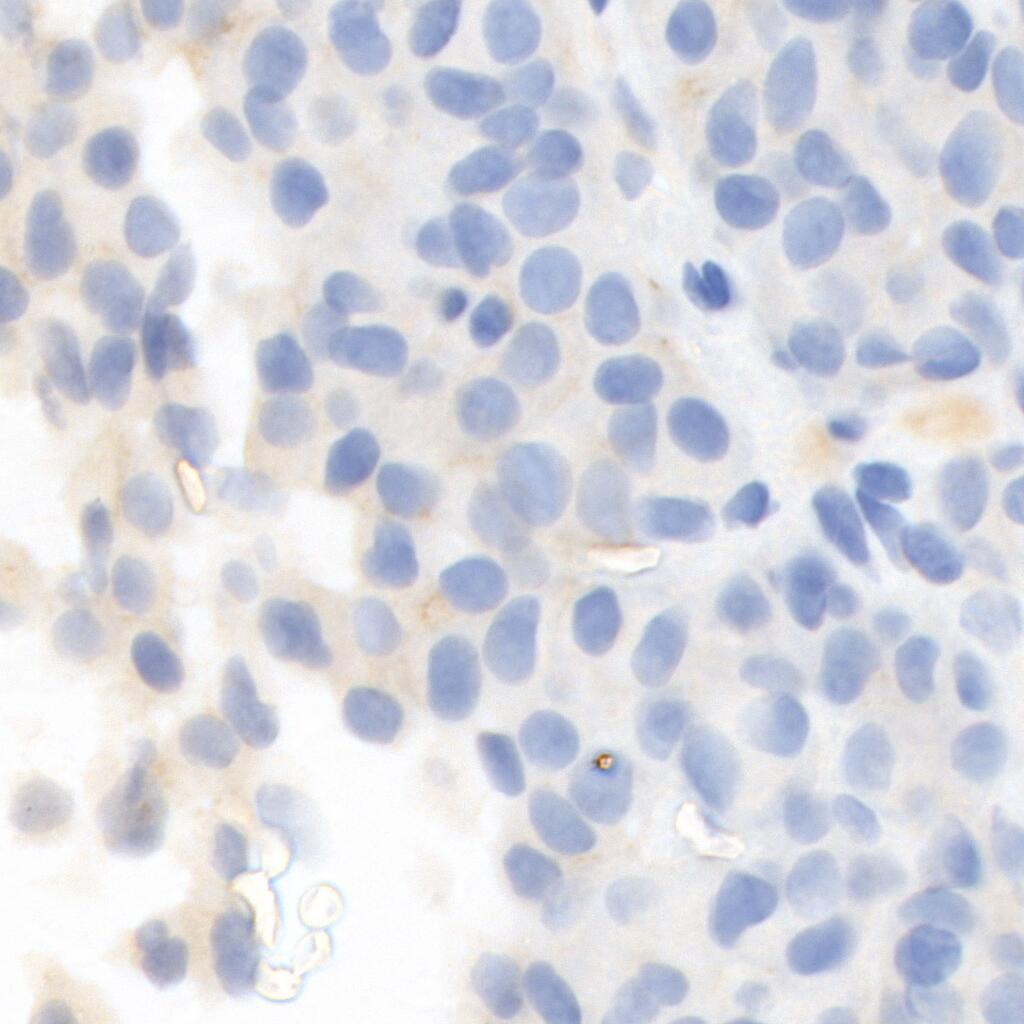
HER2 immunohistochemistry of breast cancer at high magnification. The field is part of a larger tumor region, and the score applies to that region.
HER2 score of the region: 0, negative.